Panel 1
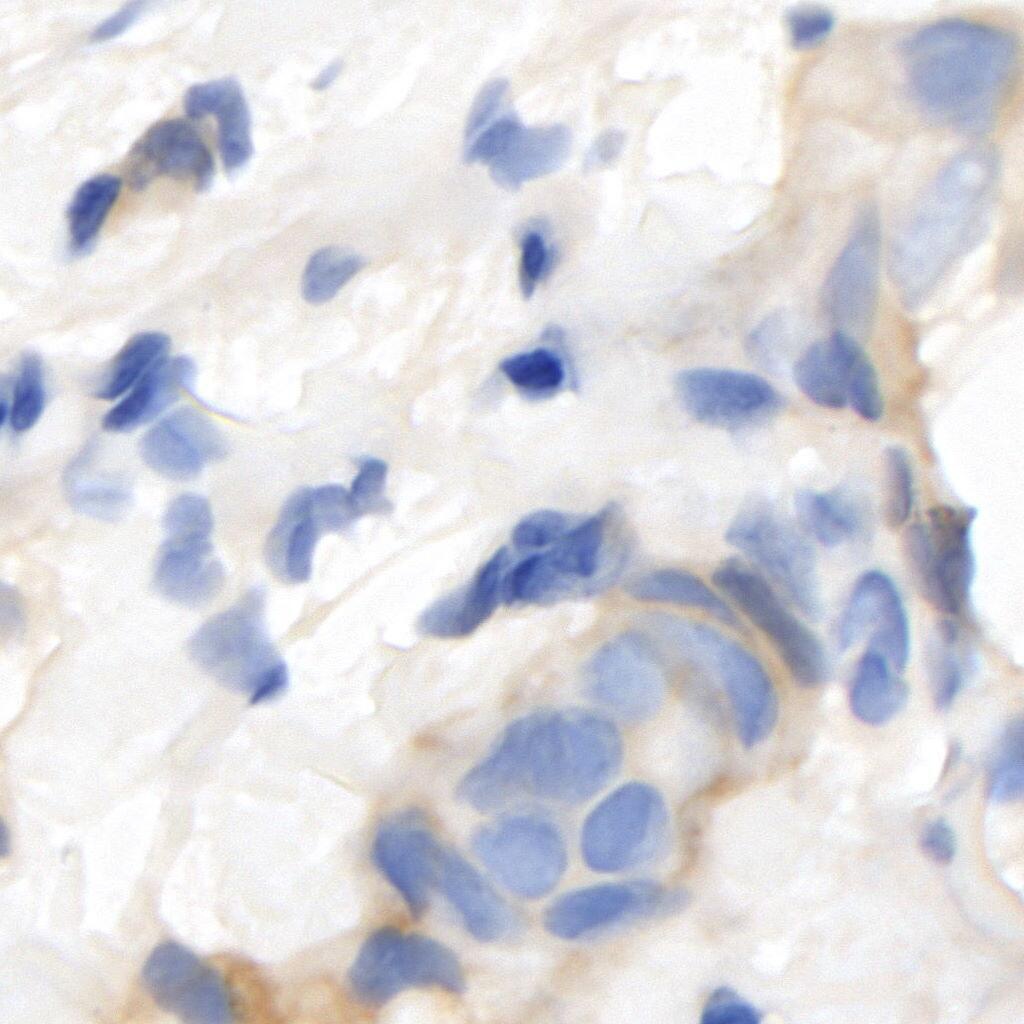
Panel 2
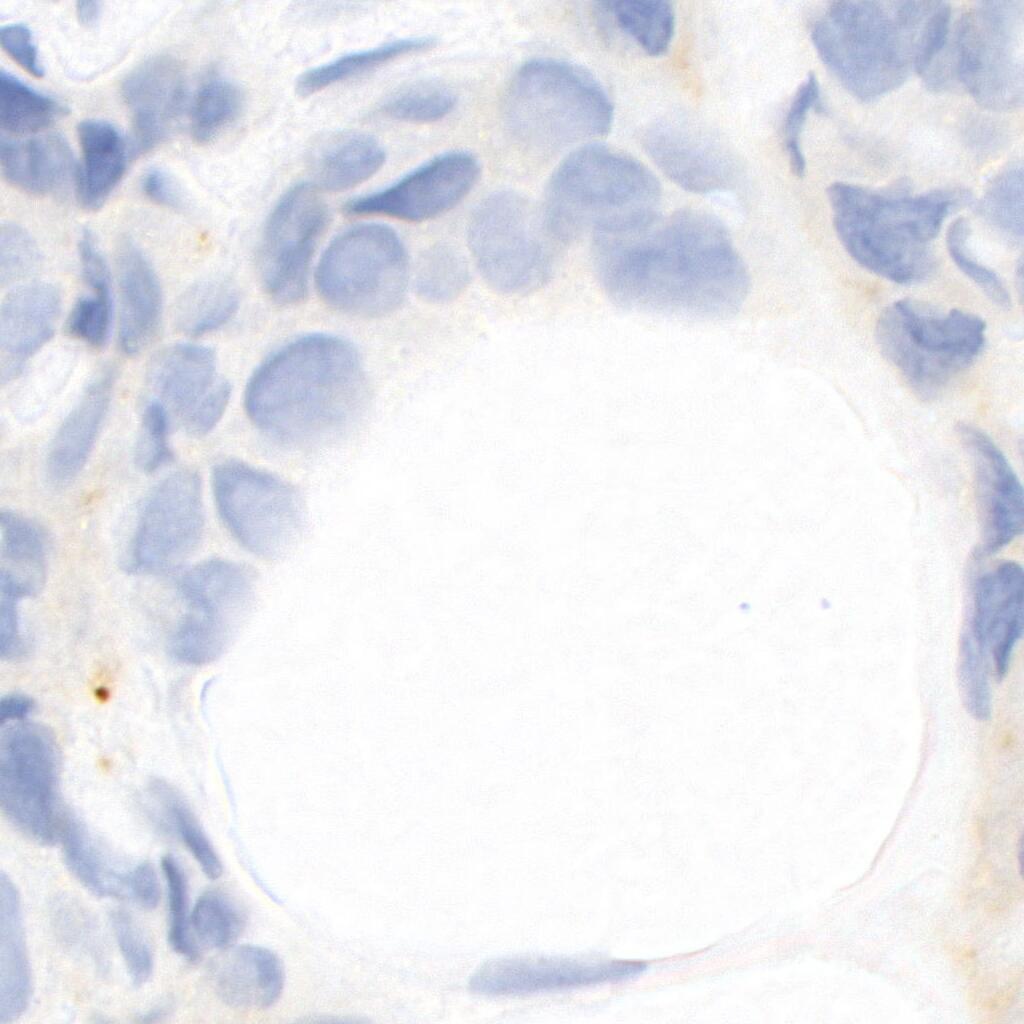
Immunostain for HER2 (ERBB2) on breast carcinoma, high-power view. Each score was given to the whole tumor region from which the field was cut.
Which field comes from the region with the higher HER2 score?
The region of Panel 1 (1+) scores higher than the region of Panel 2 (0).
Panel 1: negative.
Panel 2: negative.